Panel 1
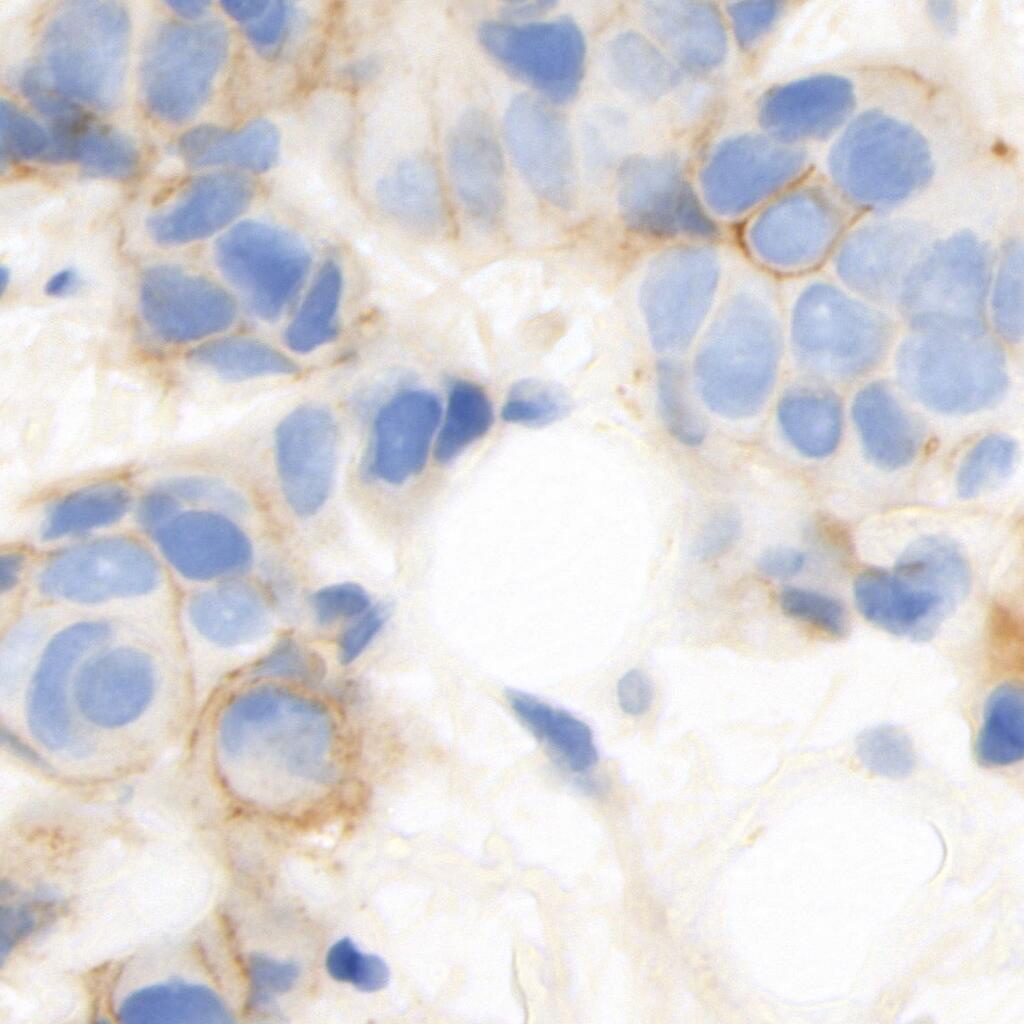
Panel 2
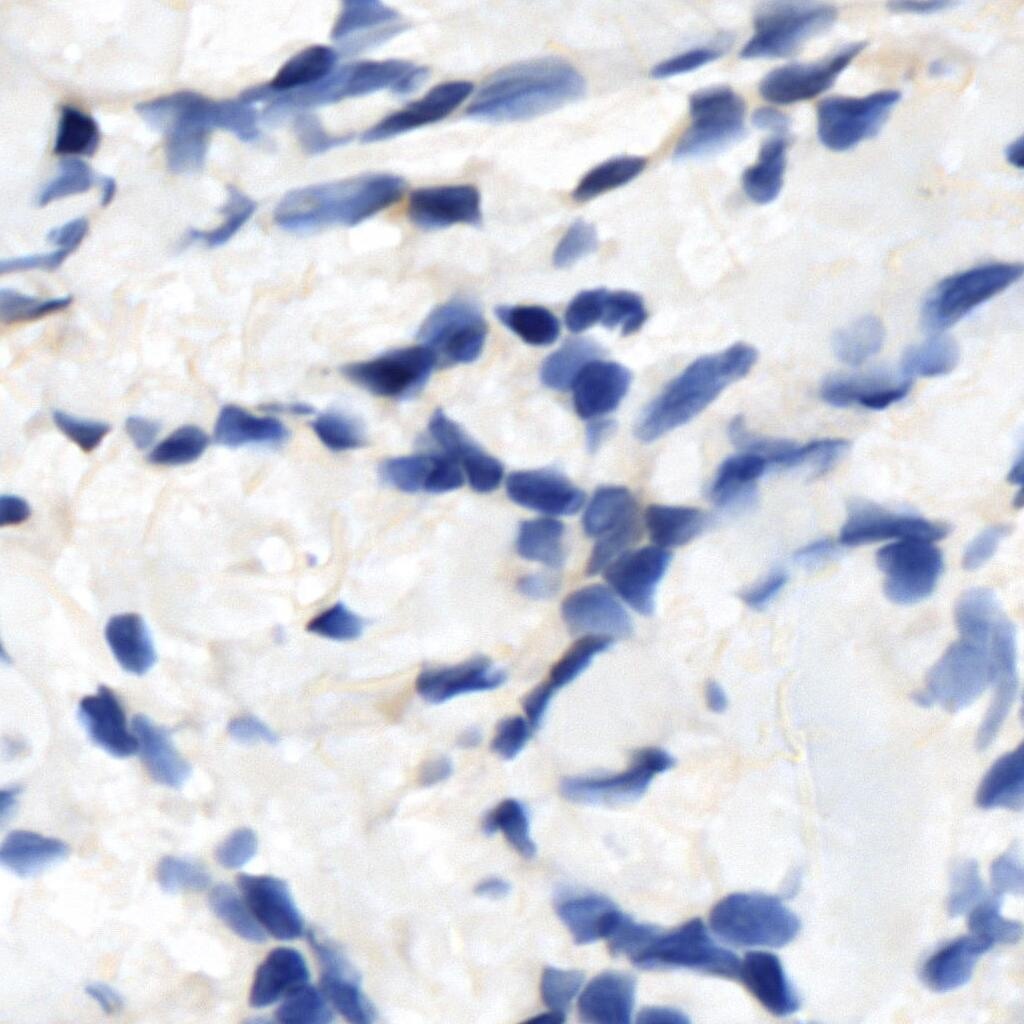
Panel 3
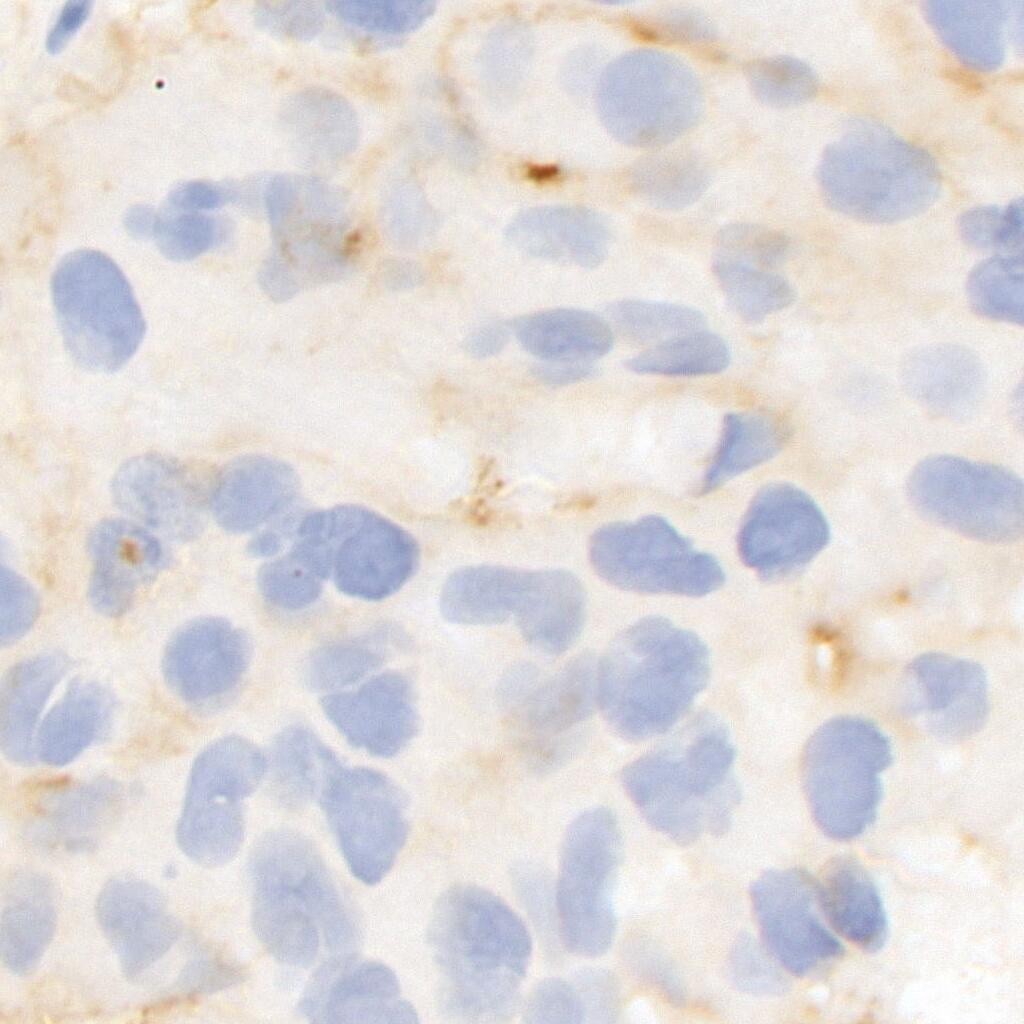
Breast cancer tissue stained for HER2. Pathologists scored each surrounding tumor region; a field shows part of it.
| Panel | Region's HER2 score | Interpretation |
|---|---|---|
| 1 | 1+ | negative |
| 2 | 0 | negative |
| 3 | 1+ | negative |